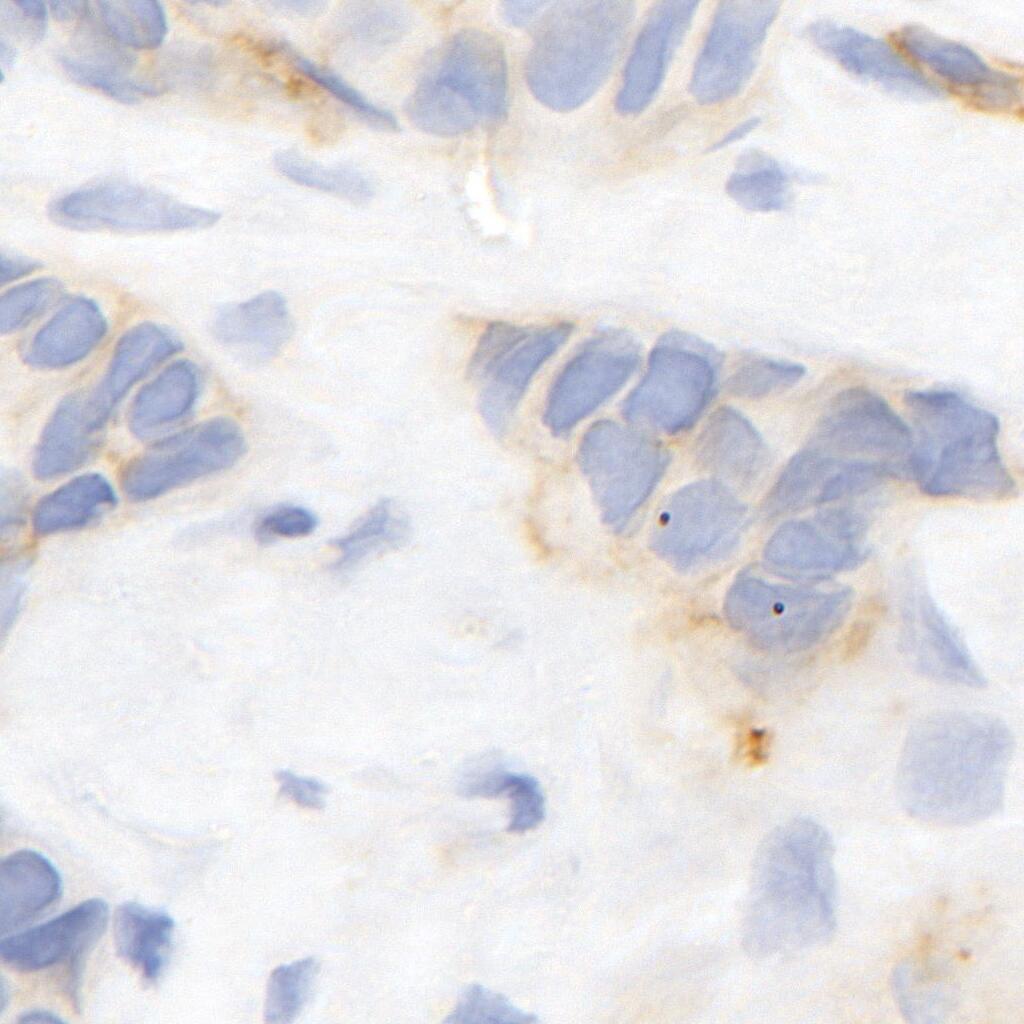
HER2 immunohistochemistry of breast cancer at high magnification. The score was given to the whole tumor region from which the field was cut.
HER2 score of the region: 1+
Interpretation: negative